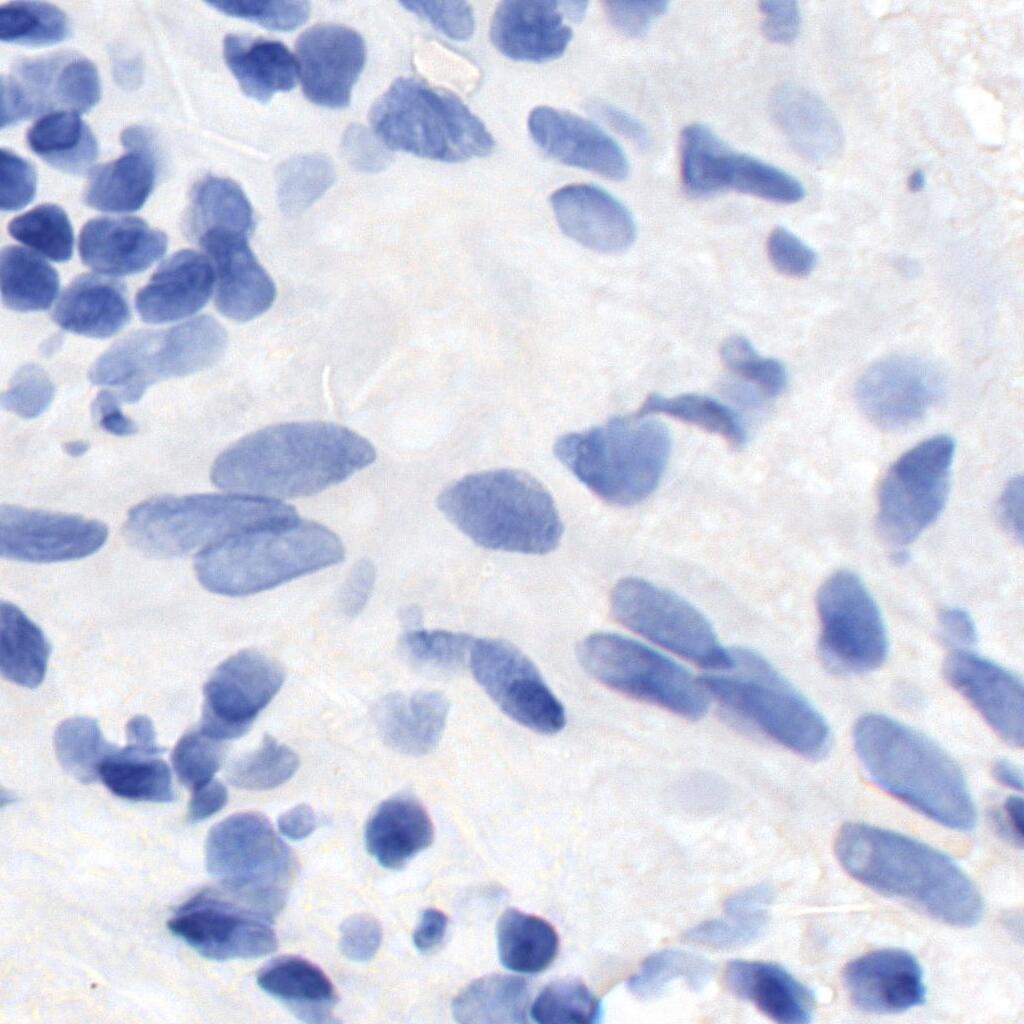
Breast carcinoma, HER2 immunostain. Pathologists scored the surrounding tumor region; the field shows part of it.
{"region_her2_ihc_score": "0", "interpretation": "negative"}